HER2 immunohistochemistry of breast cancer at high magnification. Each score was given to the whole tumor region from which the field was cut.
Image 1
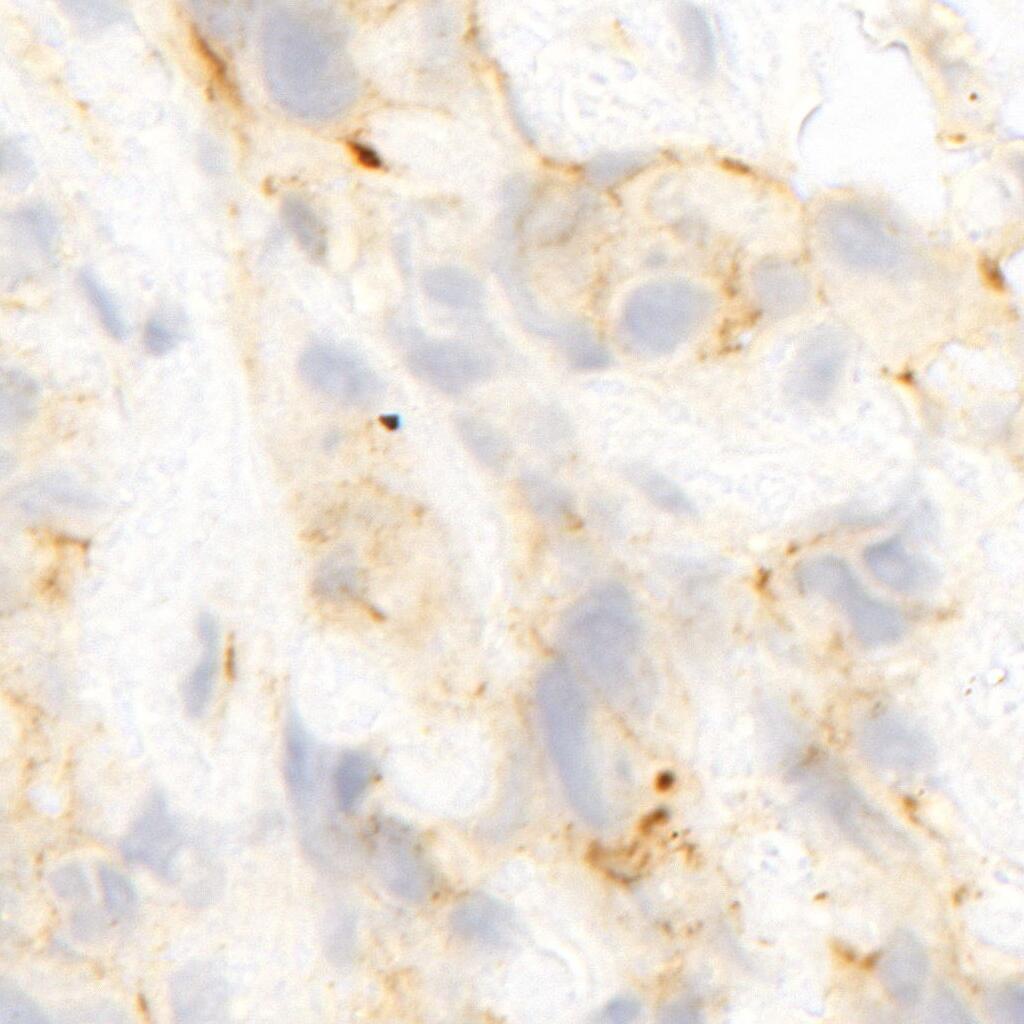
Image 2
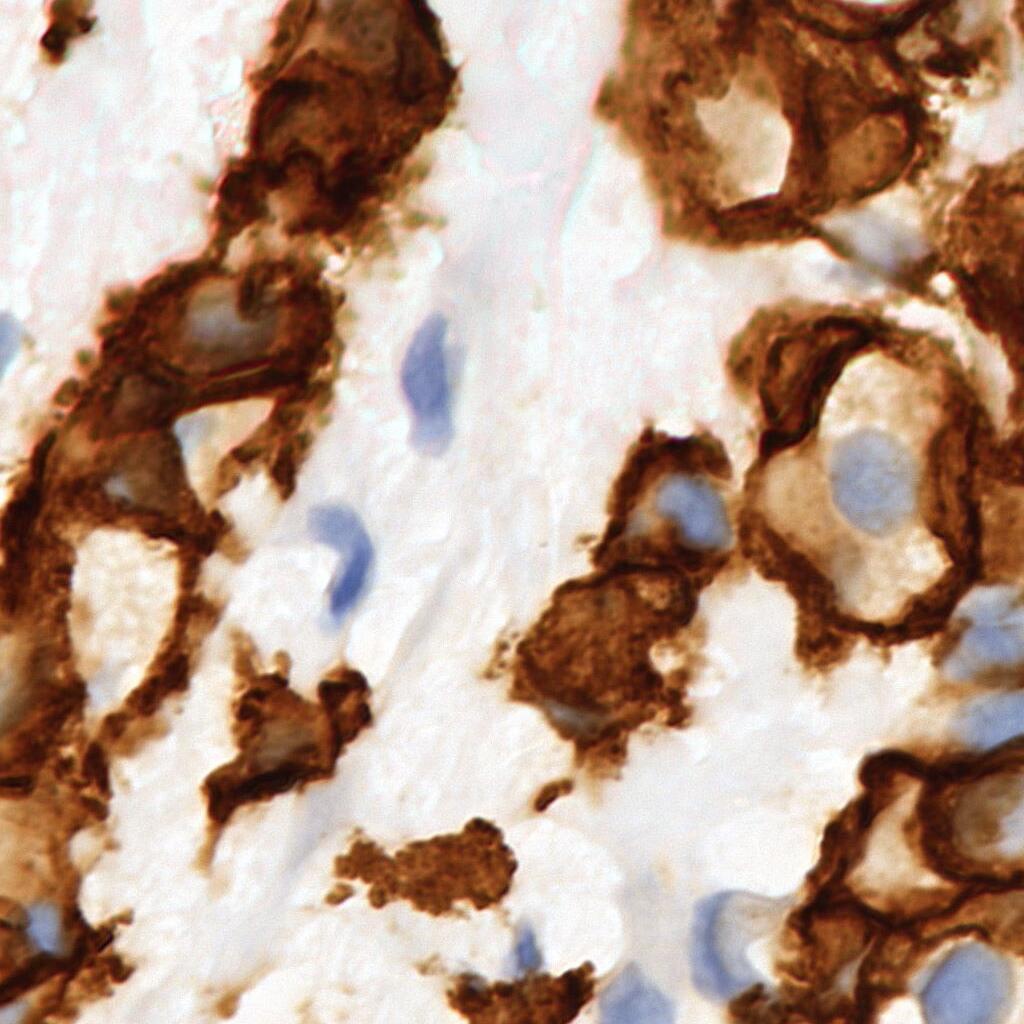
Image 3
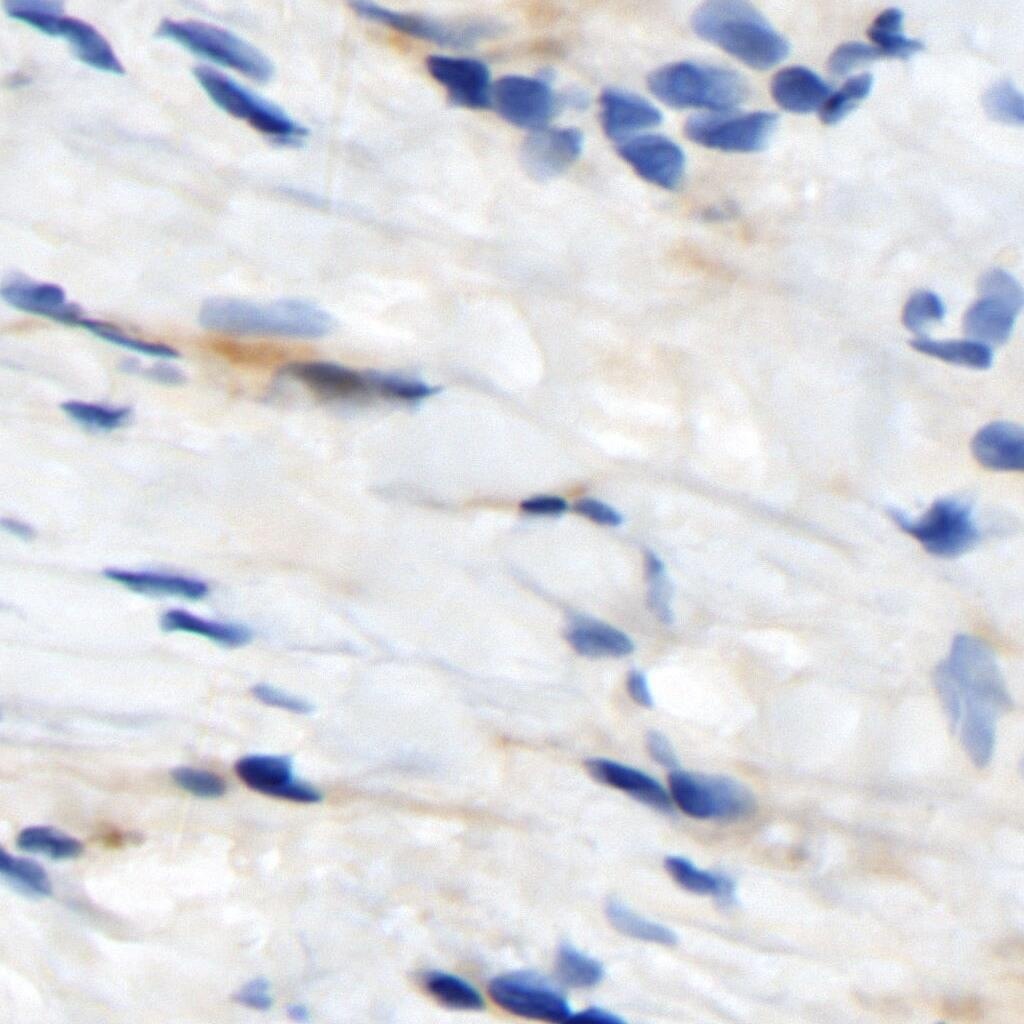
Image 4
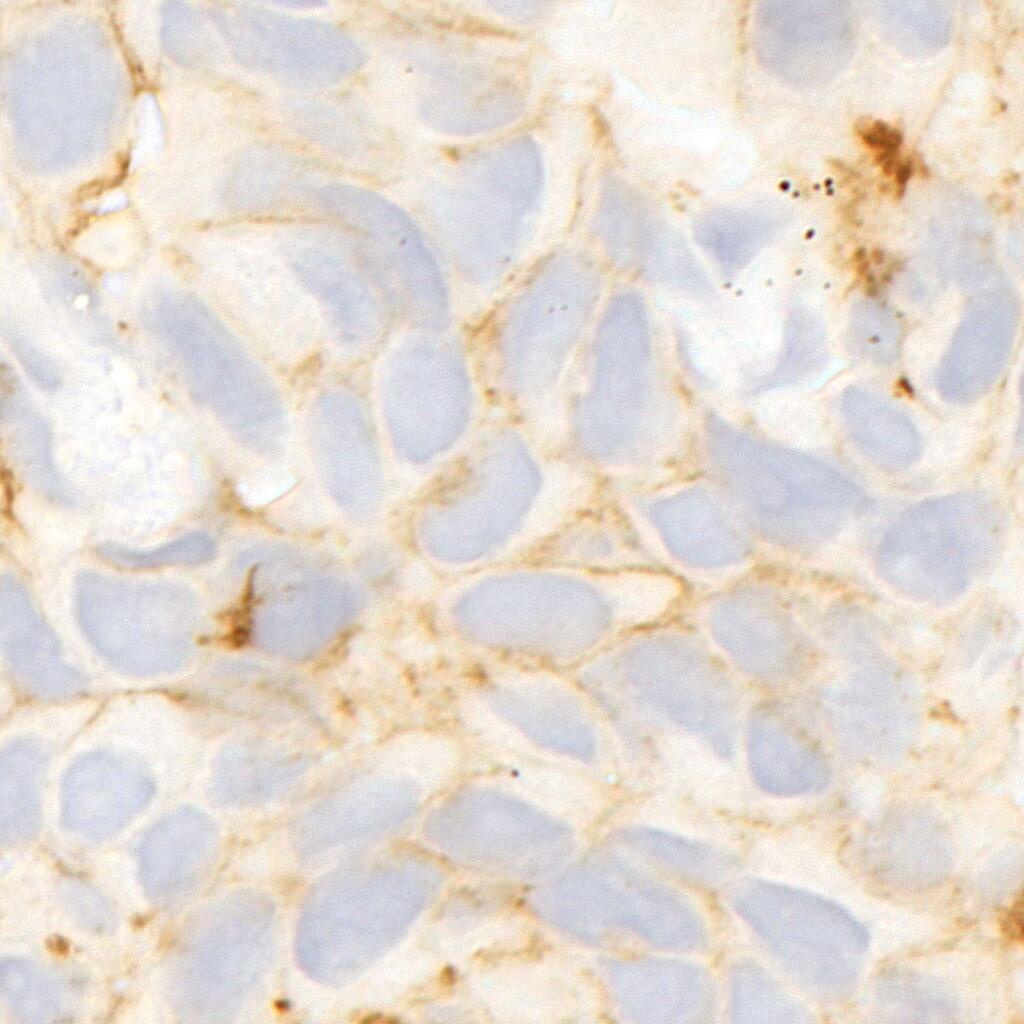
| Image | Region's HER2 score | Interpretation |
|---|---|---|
| 1 | 1+ | negative |
| 2 | 3+ | positive |
| 3 | 0 | negative |
| 4 | 1+ | negative |